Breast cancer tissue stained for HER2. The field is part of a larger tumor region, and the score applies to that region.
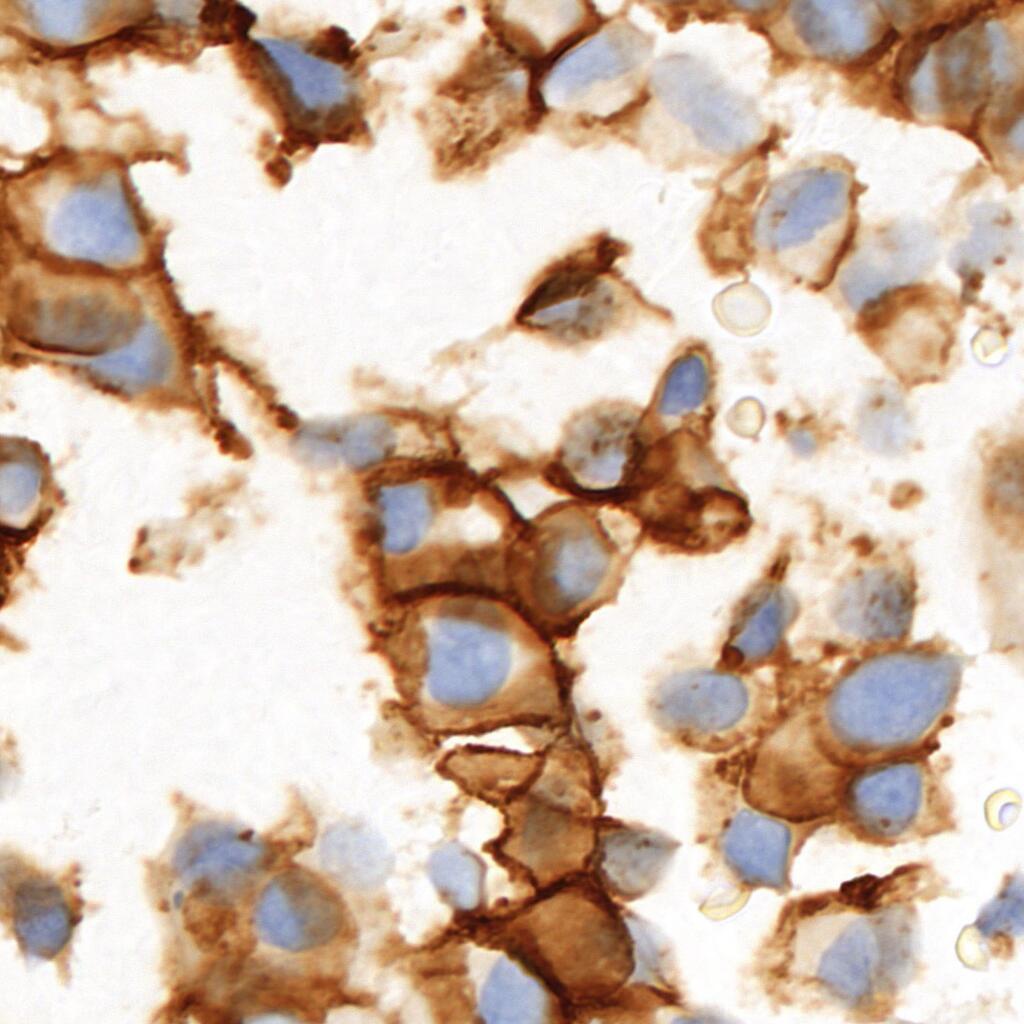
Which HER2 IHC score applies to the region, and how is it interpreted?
IHC score of the tumor region: 3+ (positive).